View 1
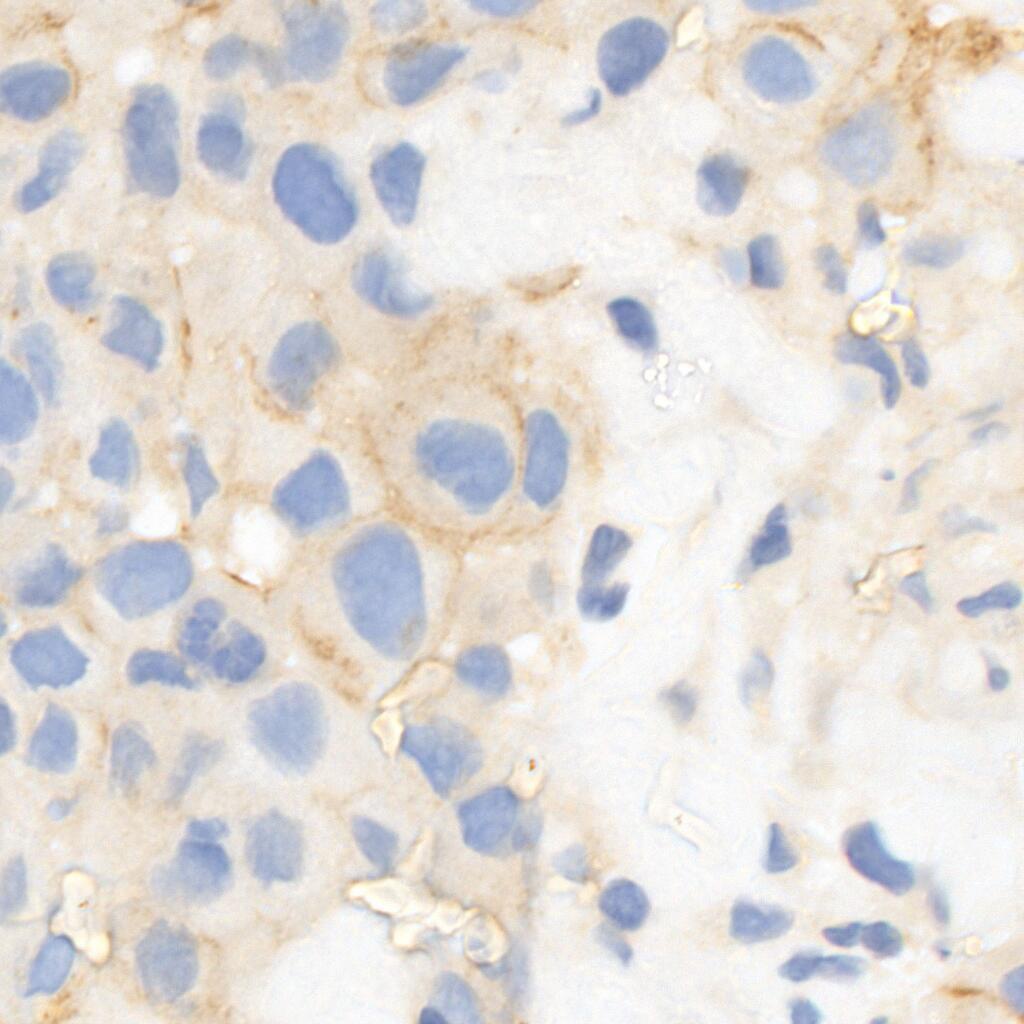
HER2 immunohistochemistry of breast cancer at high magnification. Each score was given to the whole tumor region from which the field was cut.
HER2 score of the region: 1+
Interpretation: negative
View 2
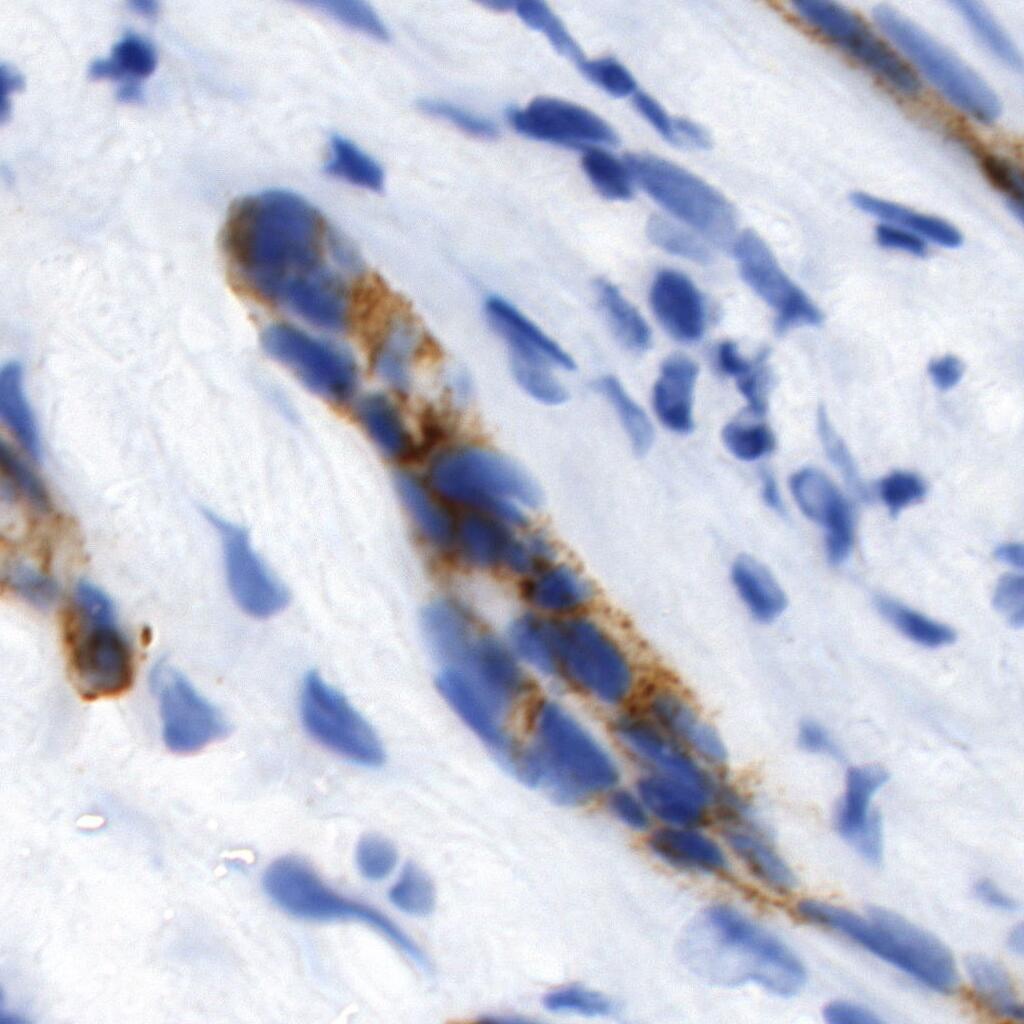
IHC score of the tumor region: 1+
Interpretation: negative